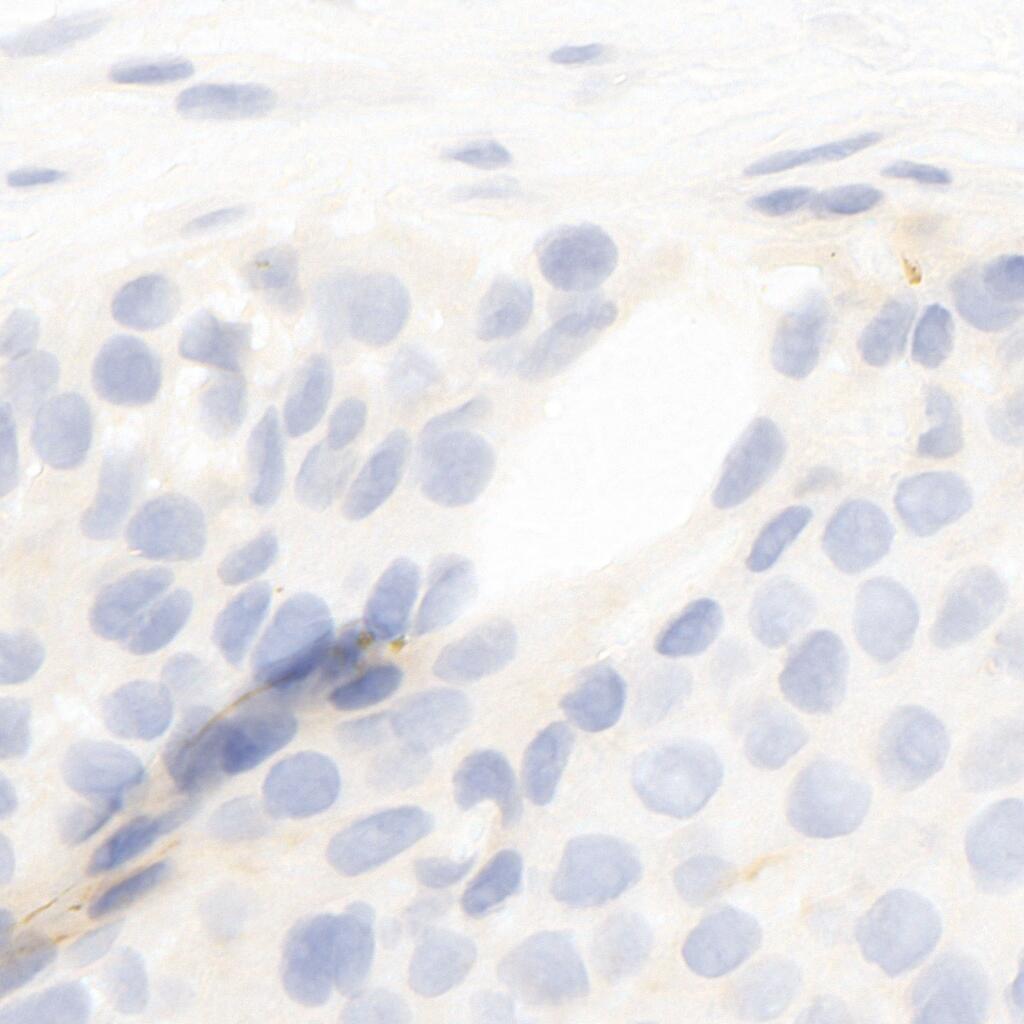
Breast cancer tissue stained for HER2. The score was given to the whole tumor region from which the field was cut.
The region is negative for HER2 by immunohistochemistry (score 0).